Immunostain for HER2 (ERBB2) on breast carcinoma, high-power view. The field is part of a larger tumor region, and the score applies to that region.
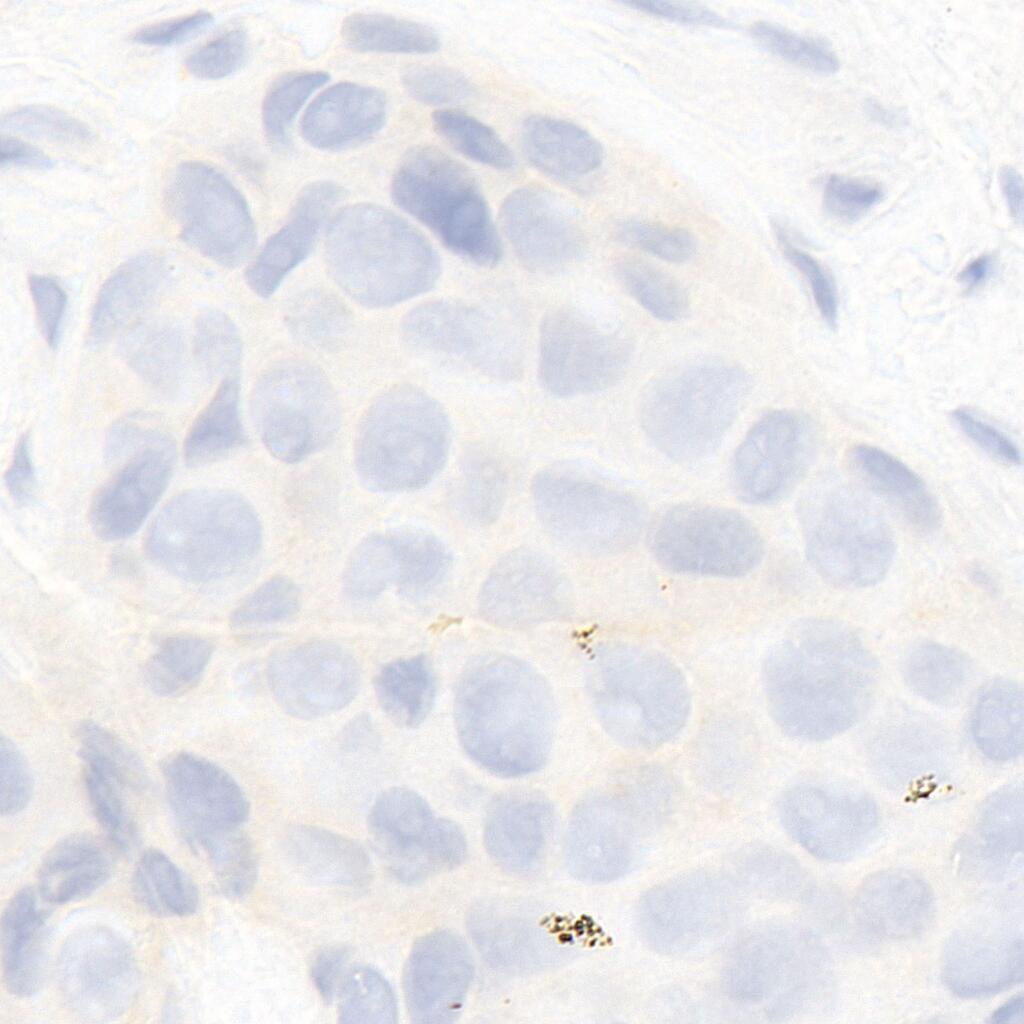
HER2 score of the region: 0
Interpretation: negative